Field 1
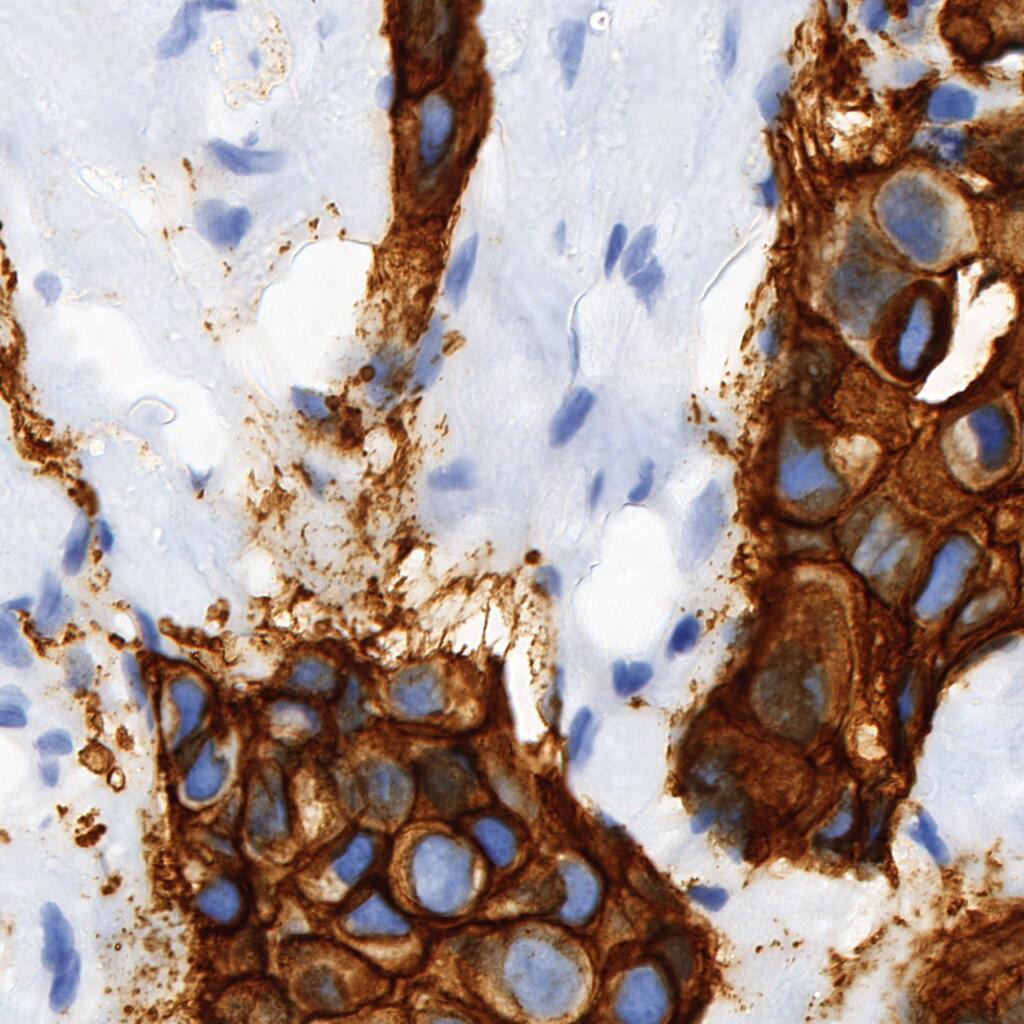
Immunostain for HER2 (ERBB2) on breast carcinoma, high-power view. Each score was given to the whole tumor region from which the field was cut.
HER2 score of the region: 3+, positive. This score means intense, complete circumferential membrane staining in over 10% of tumor cells.
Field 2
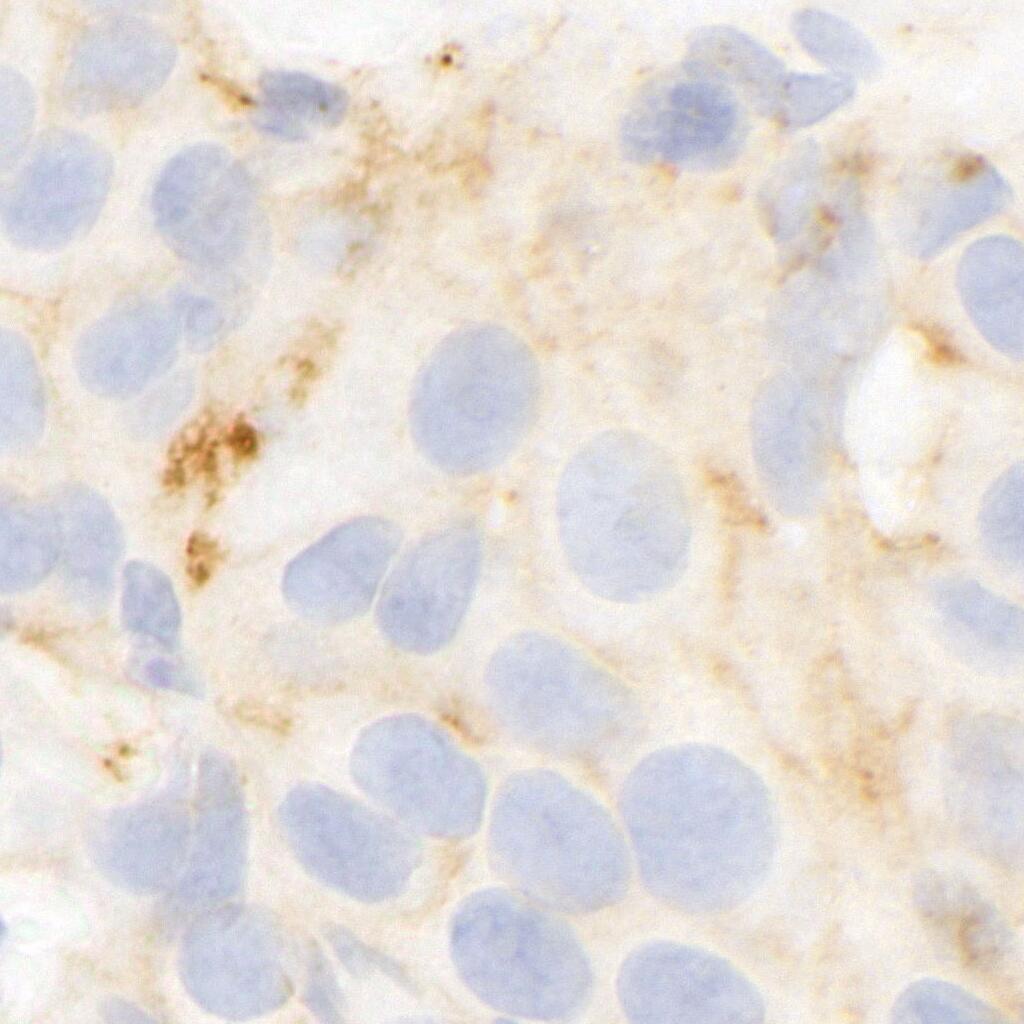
The region is negative for HER2 by immunohistochemistry (score 1+).
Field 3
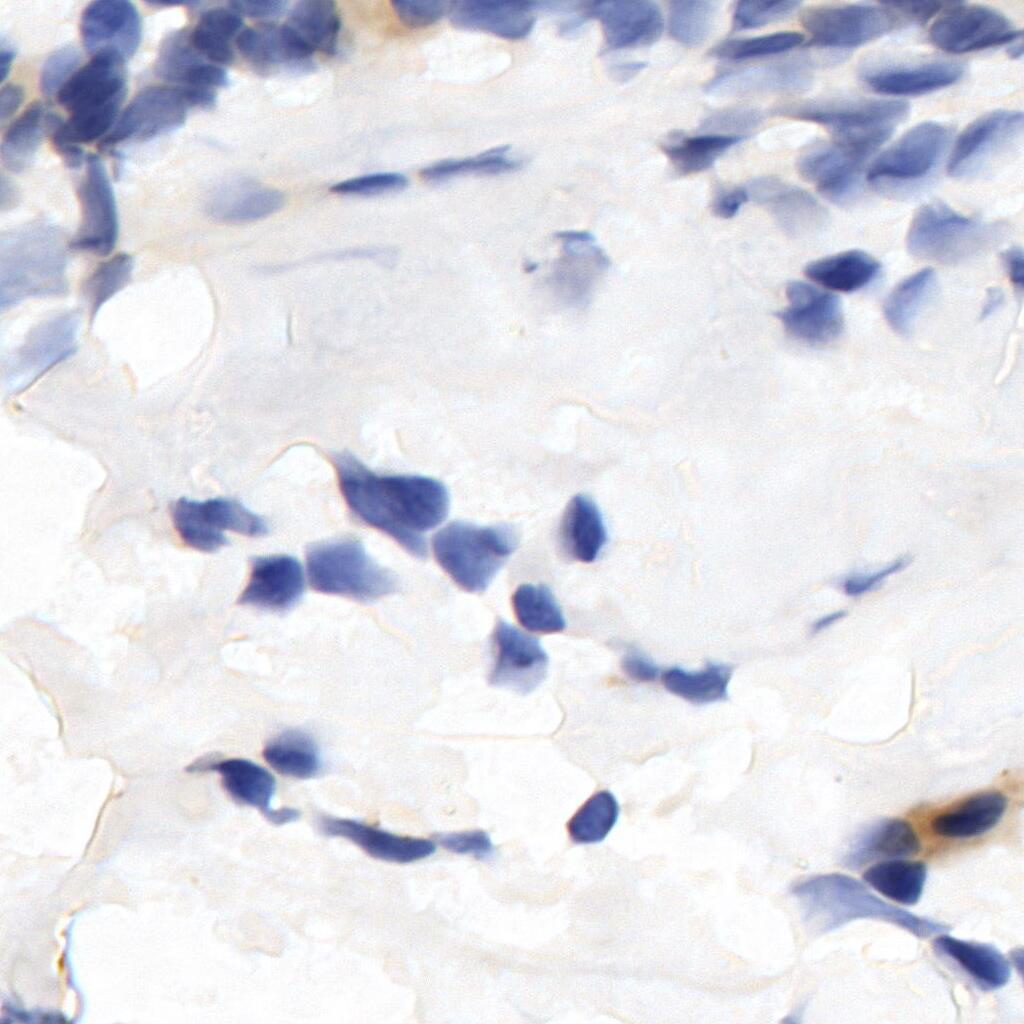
IHC score of the tumor region: 0 (negative).